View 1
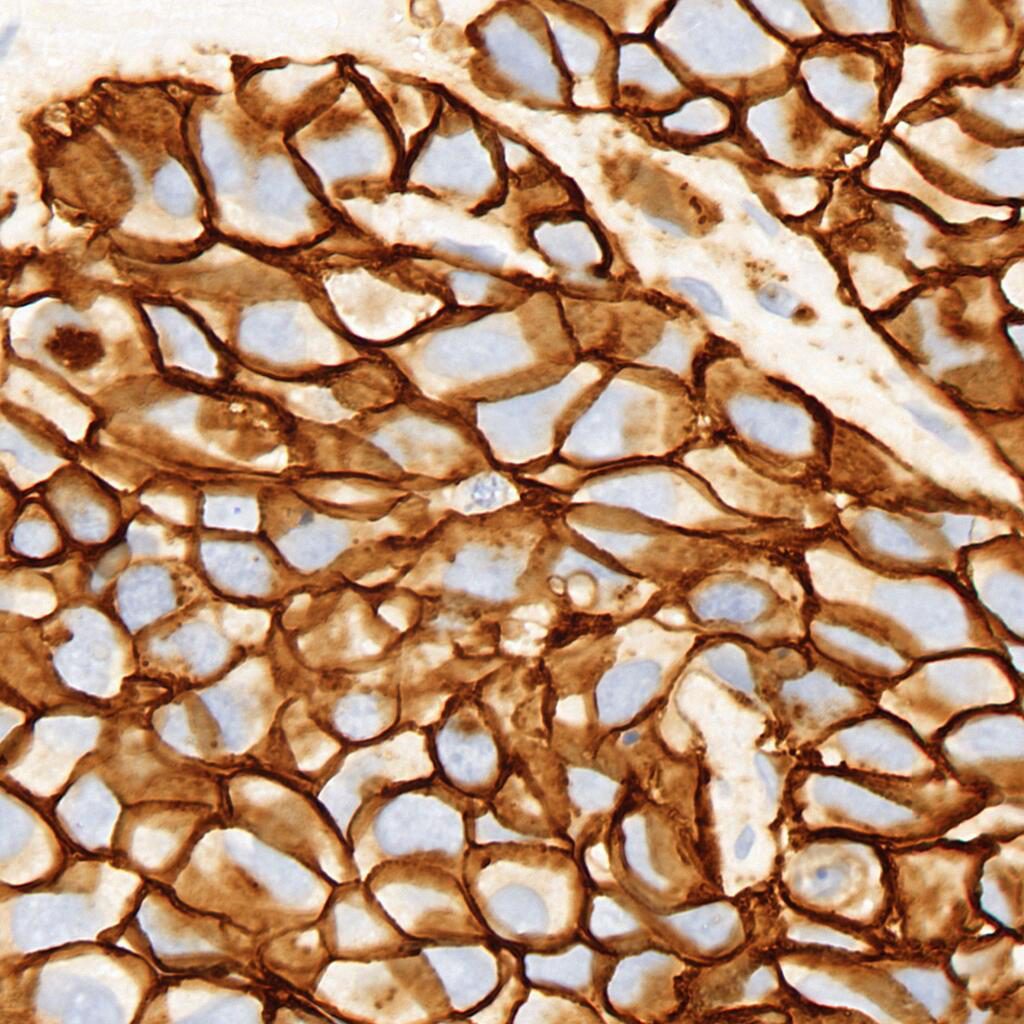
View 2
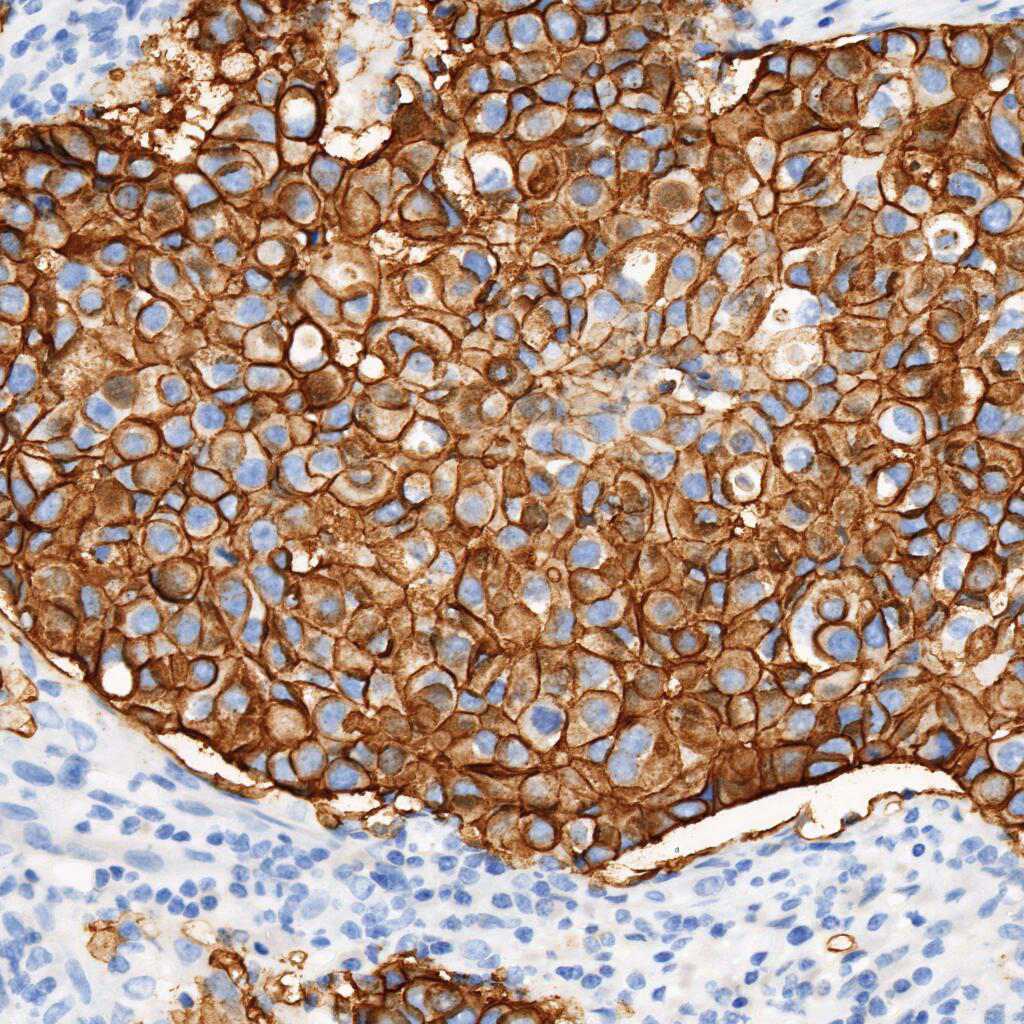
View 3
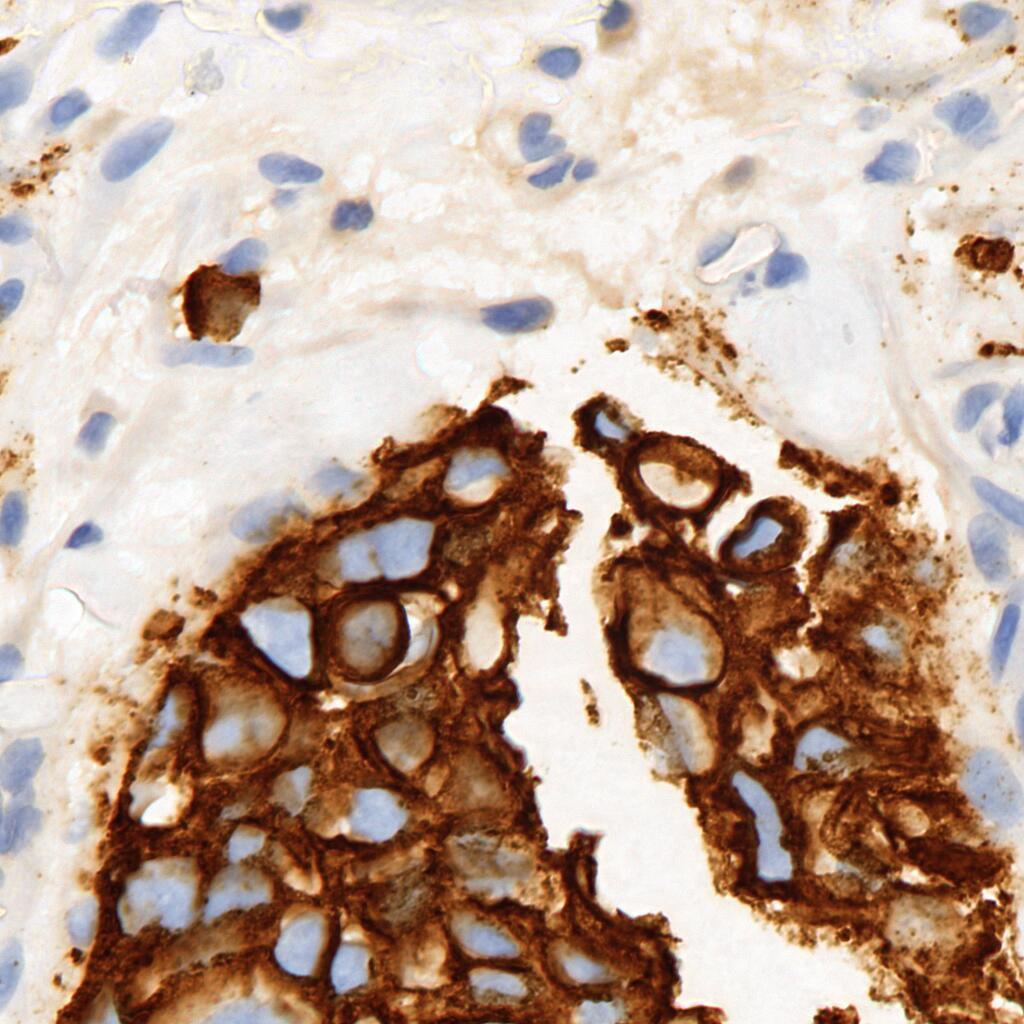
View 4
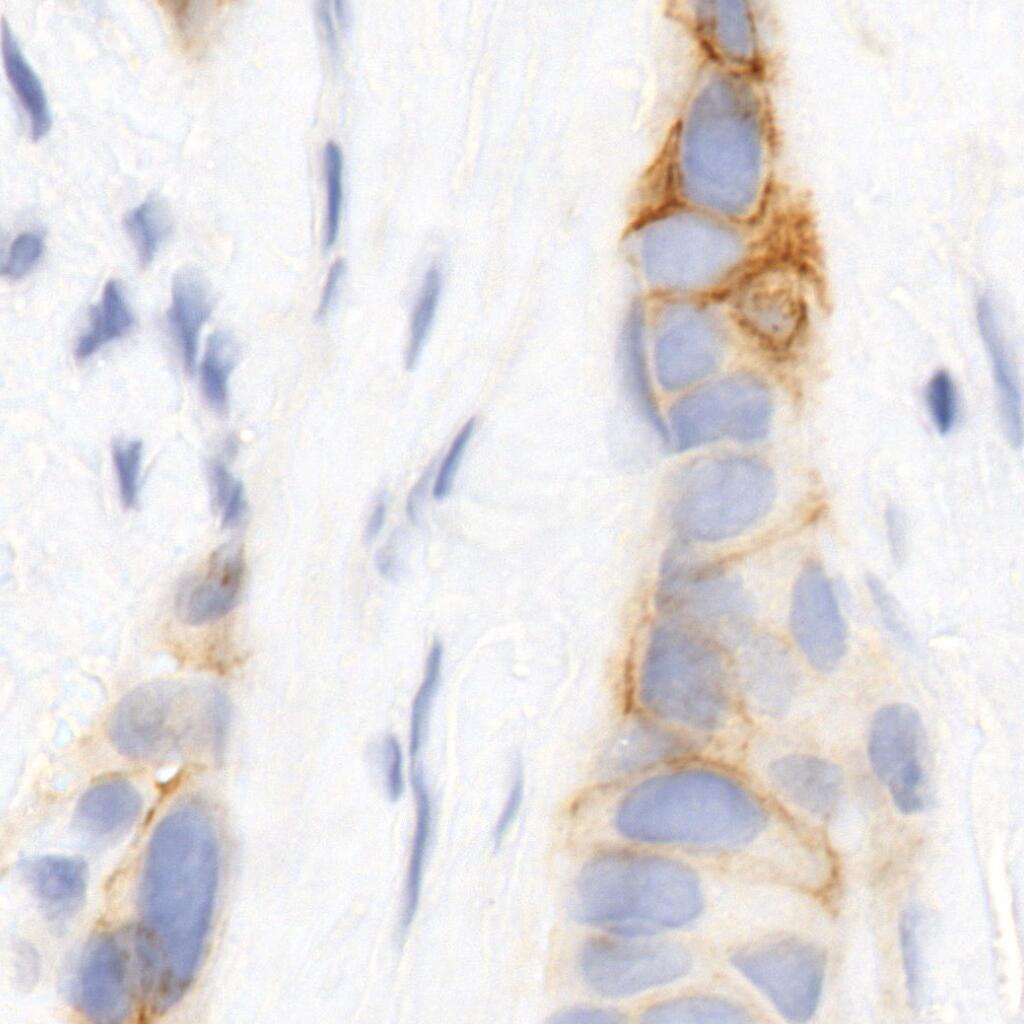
Breast carcinoma, HER2 immunostain.
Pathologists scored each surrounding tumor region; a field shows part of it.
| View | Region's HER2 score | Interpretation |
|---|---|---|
| 1 | 3+ | positive |
| 2 | 3+ | positive |
| 3 | 3+ | positive |
| 4 | 1+ | negative |